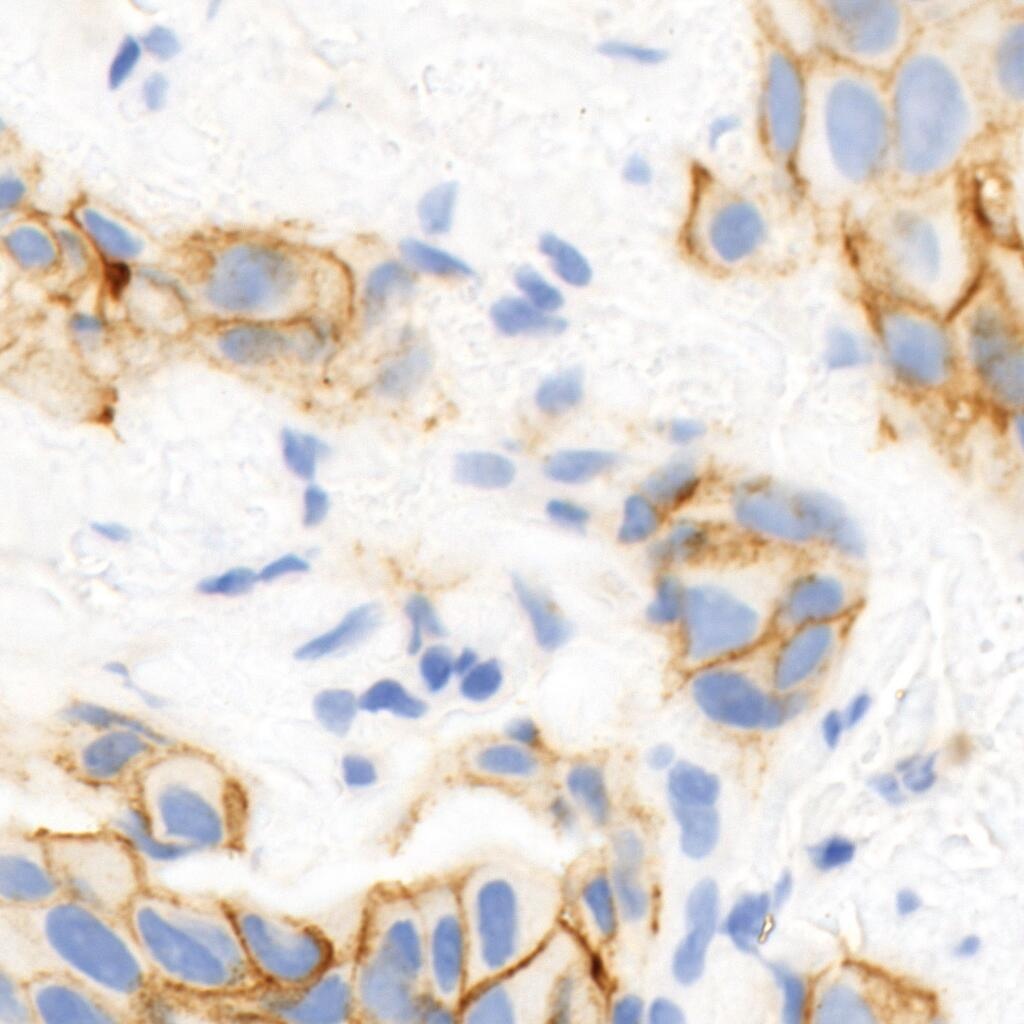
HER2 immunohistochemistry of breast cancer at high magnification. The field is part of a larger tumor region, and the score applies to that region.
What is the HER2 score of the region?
IHC score of the tumor region: 2+, equivocal.